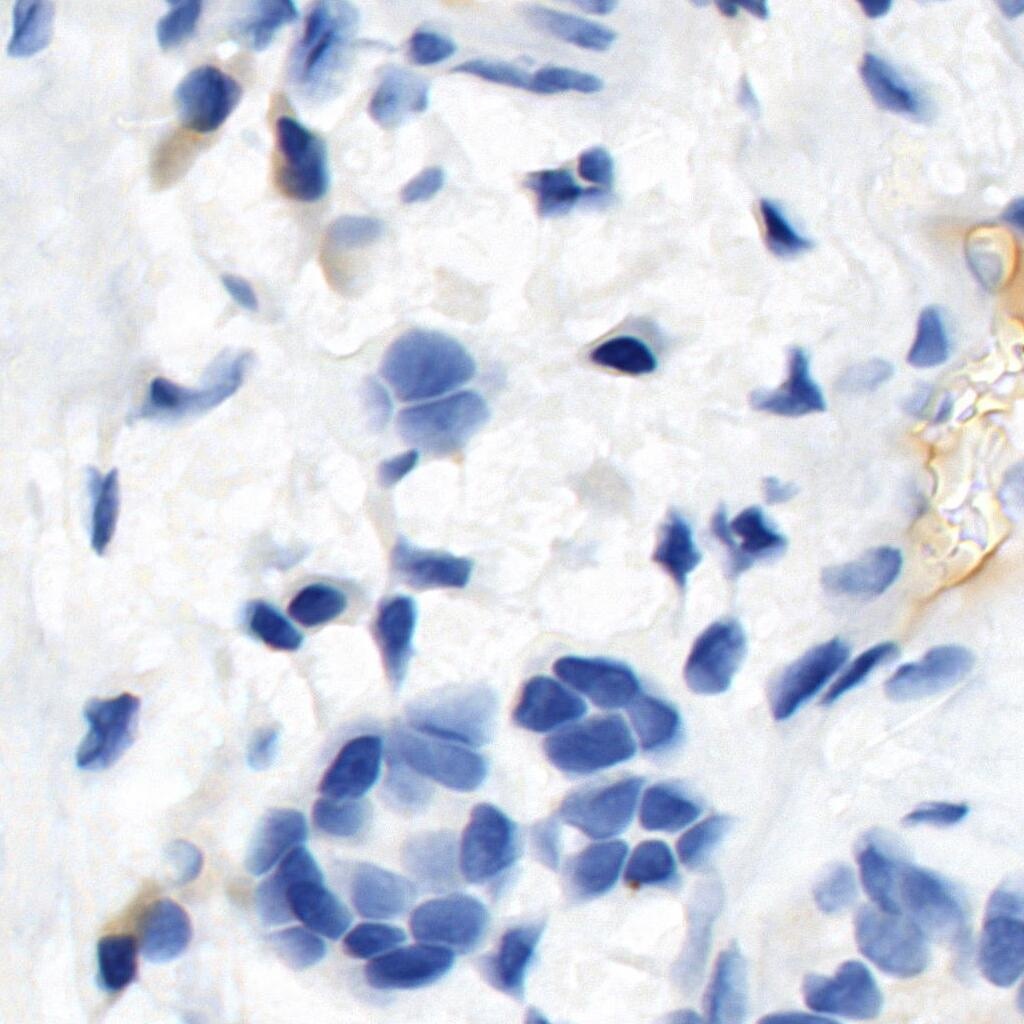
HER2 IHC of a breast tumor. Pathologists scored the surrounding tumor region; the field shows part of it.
{"region_her2_ihc_score": "0", "interpretation": "negative"}